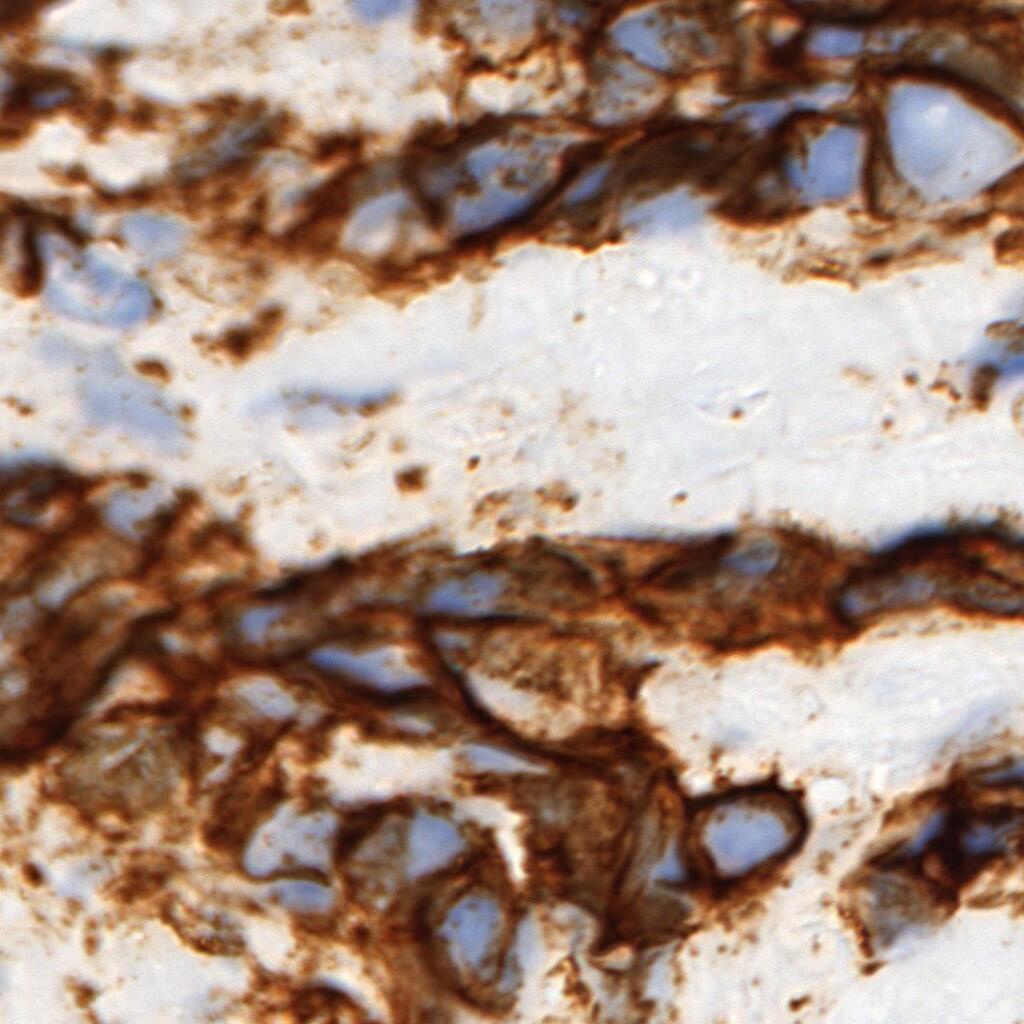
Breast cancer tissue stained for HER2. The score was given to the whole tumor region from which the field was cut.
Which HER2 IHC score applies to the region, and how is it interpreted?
HER2 score of the region: 3+, positive.